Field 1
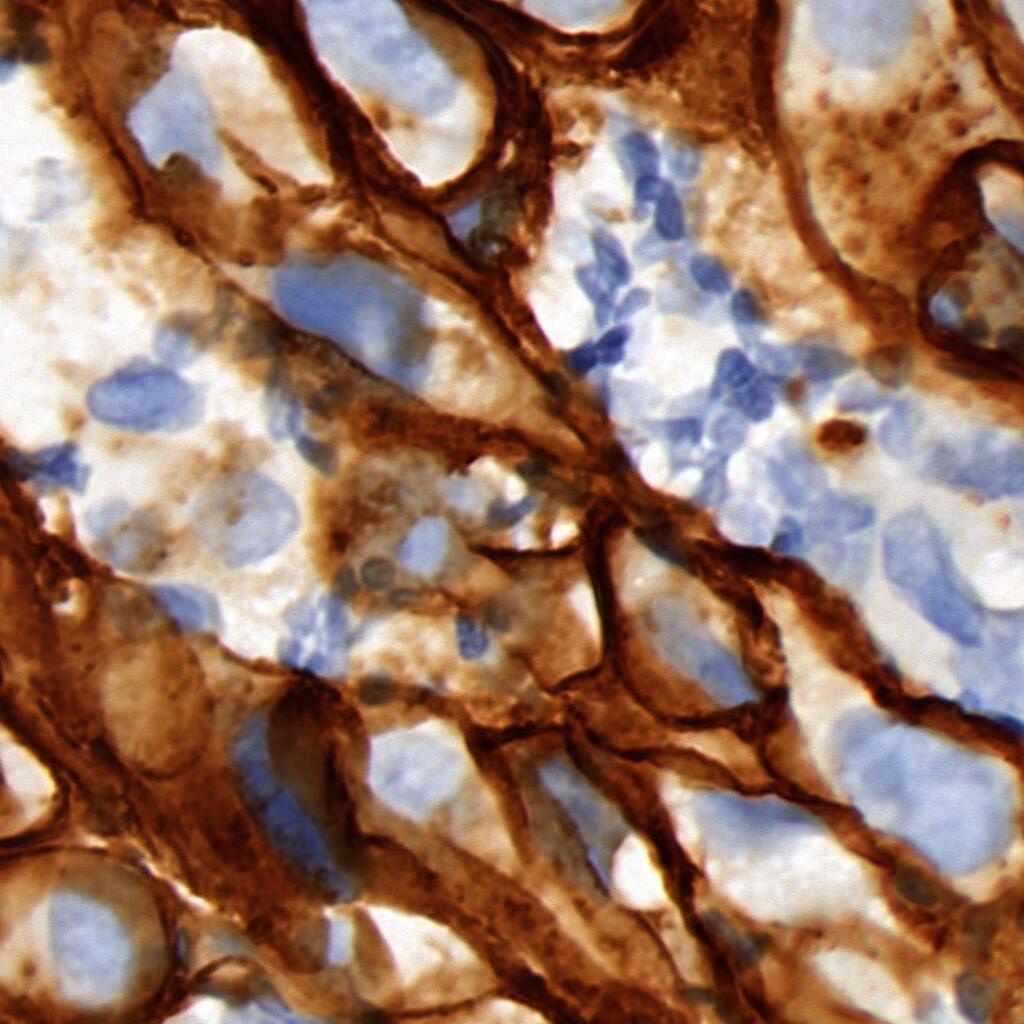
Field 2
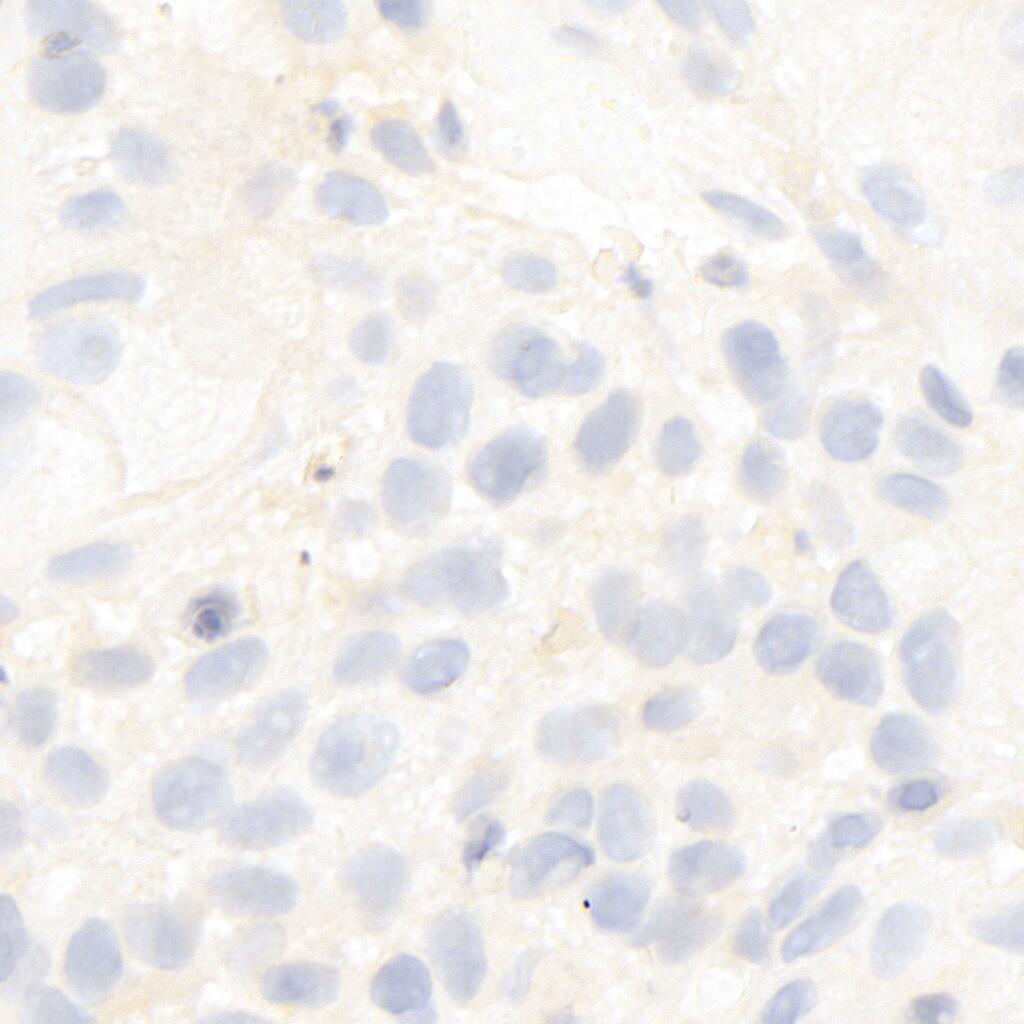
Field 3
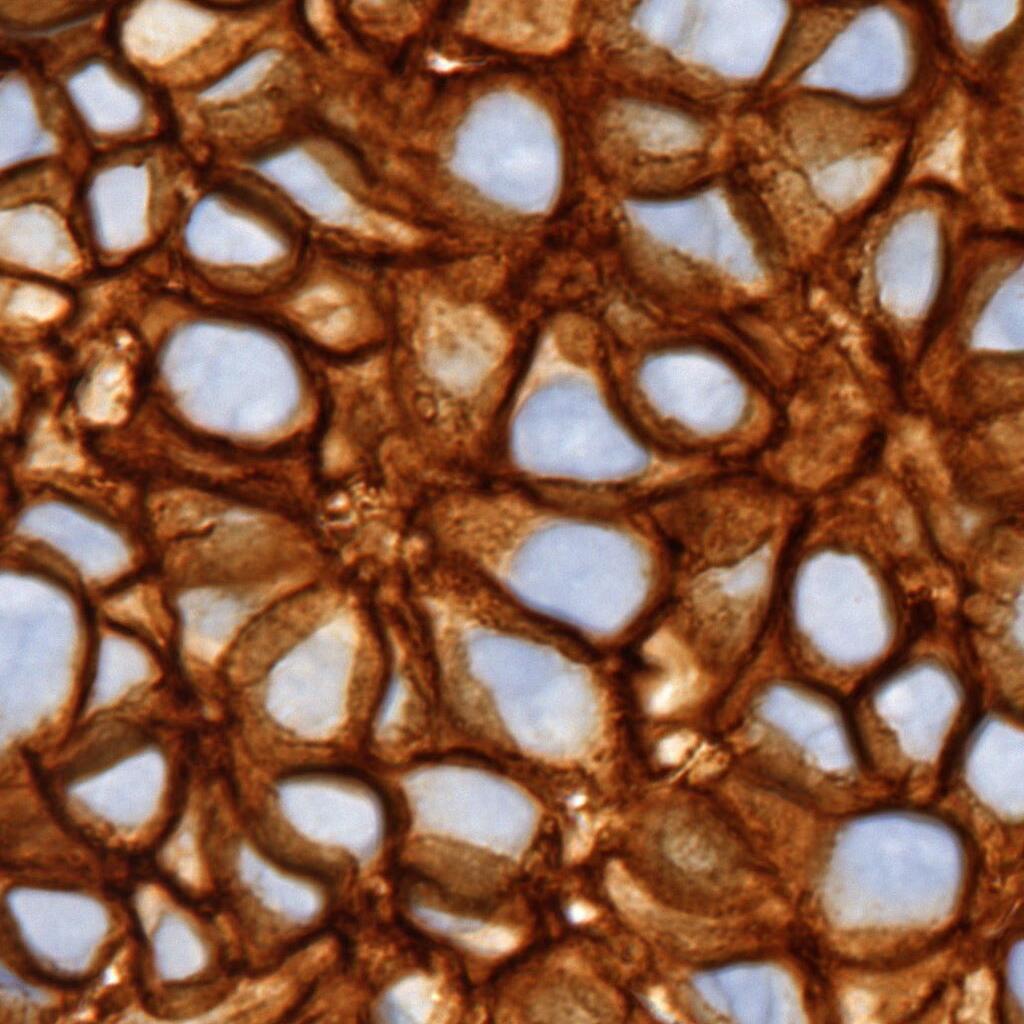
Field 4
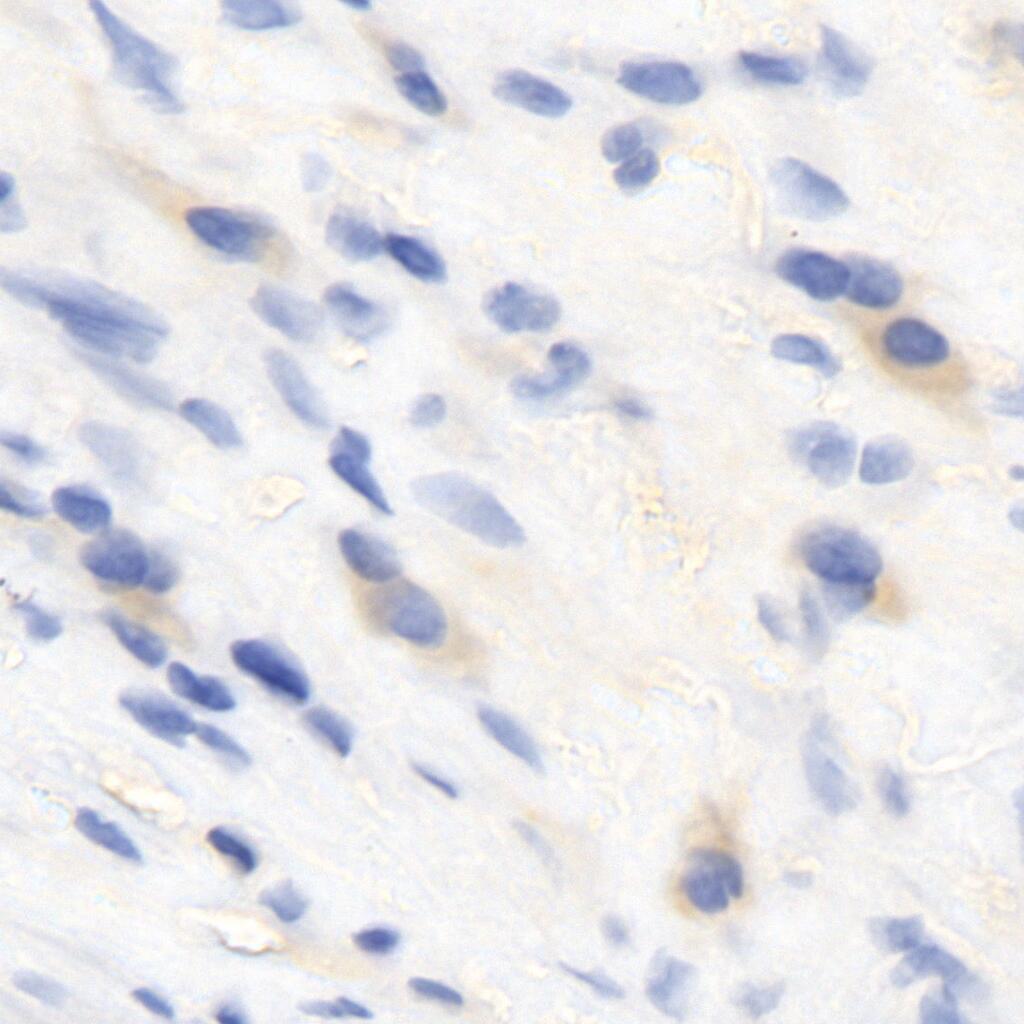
Breast cancer tissue stained for HER2.
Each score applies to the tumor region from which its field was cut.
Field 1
{"region_her2_score": "3+", "interpretation": "positive"}
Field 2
{"region_her2_ihc_score": "0", "interpretation": "negative"}
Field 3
{"region_her2_score": "3+", "interpretation": "positive"}
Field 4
{"region_her2_ihc_score": "0", "interpretation": "negative"}